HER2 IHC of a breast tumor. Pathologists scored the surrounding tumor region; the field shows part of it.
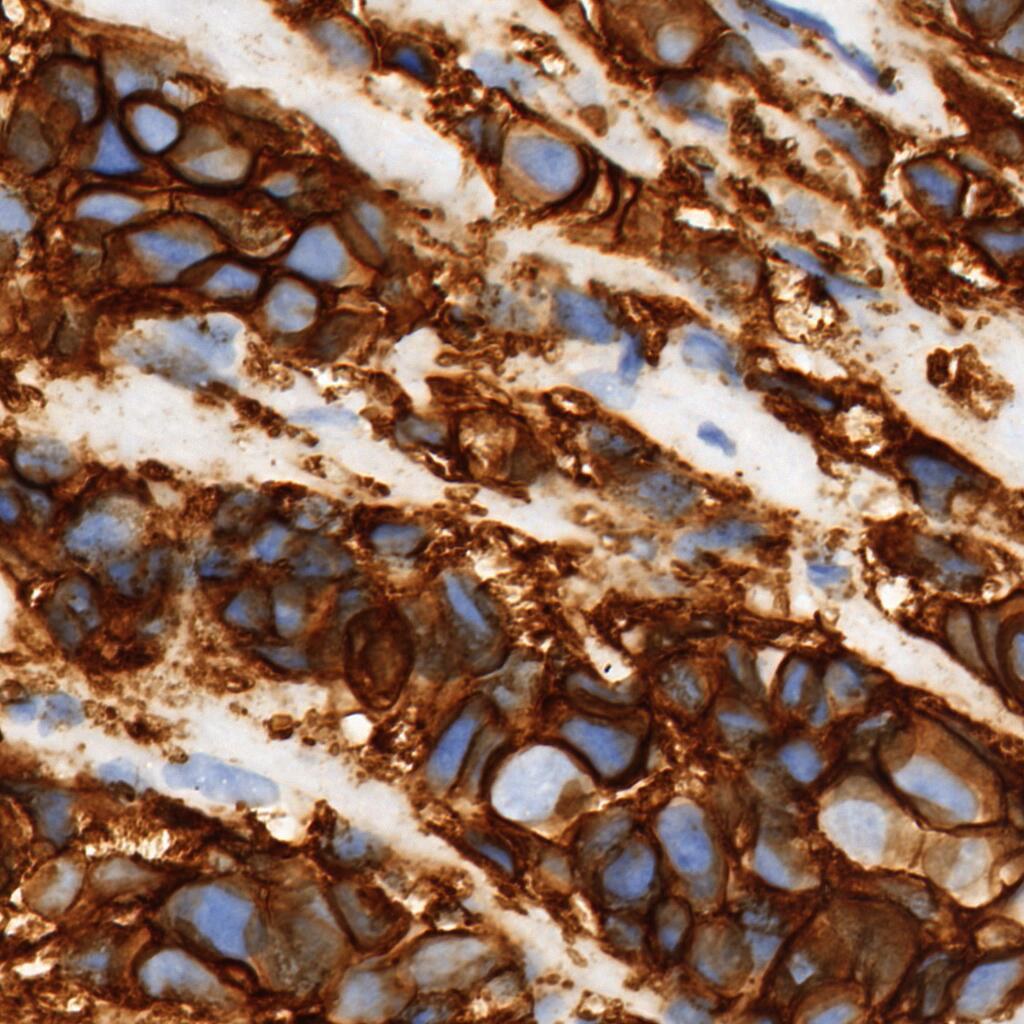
Region's HER2 IHC score: 3+
Interpretation: positive